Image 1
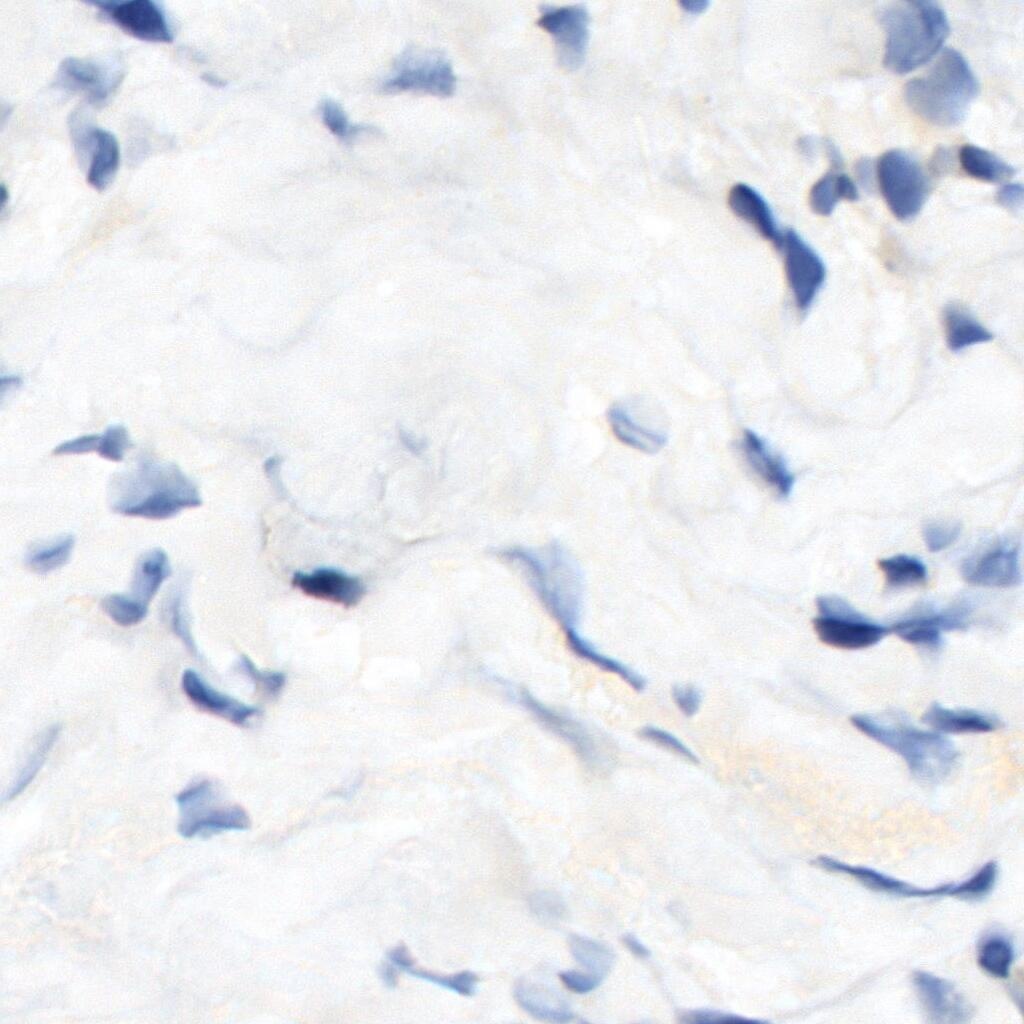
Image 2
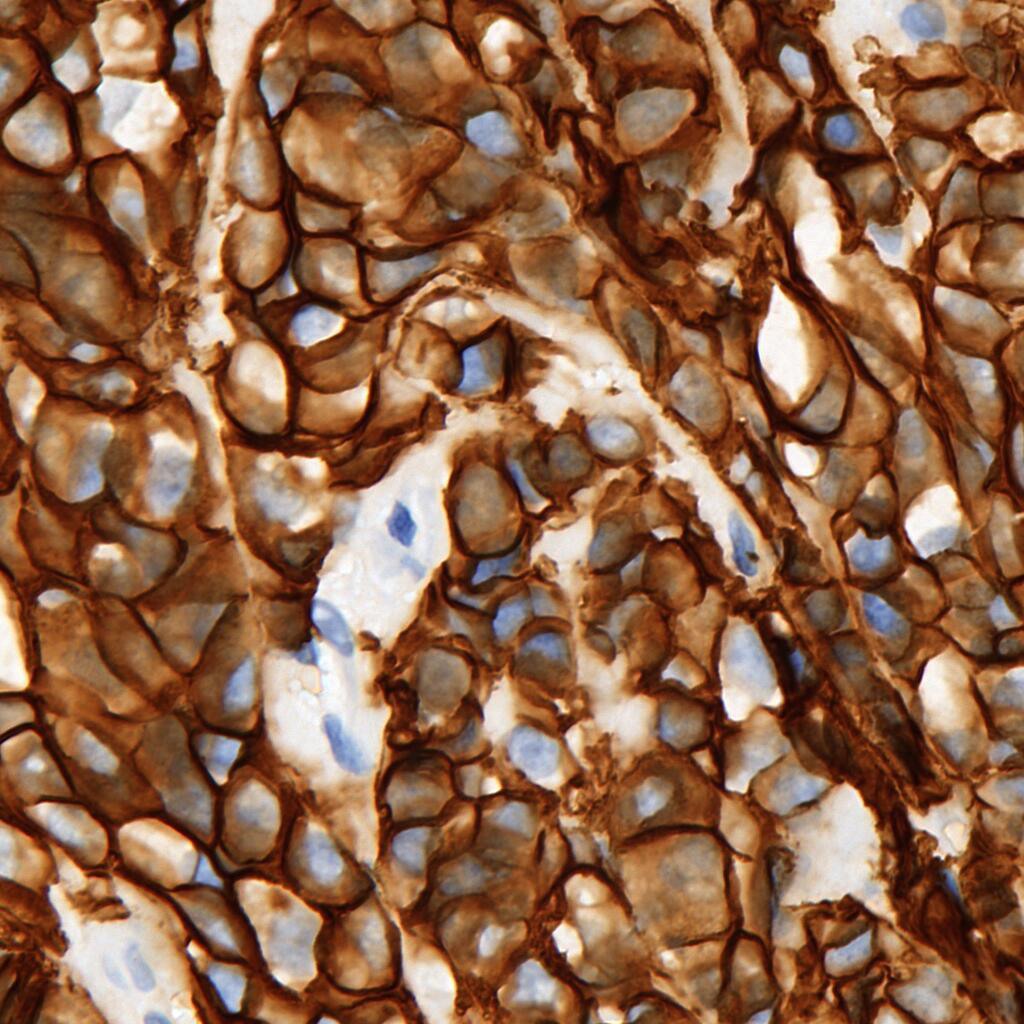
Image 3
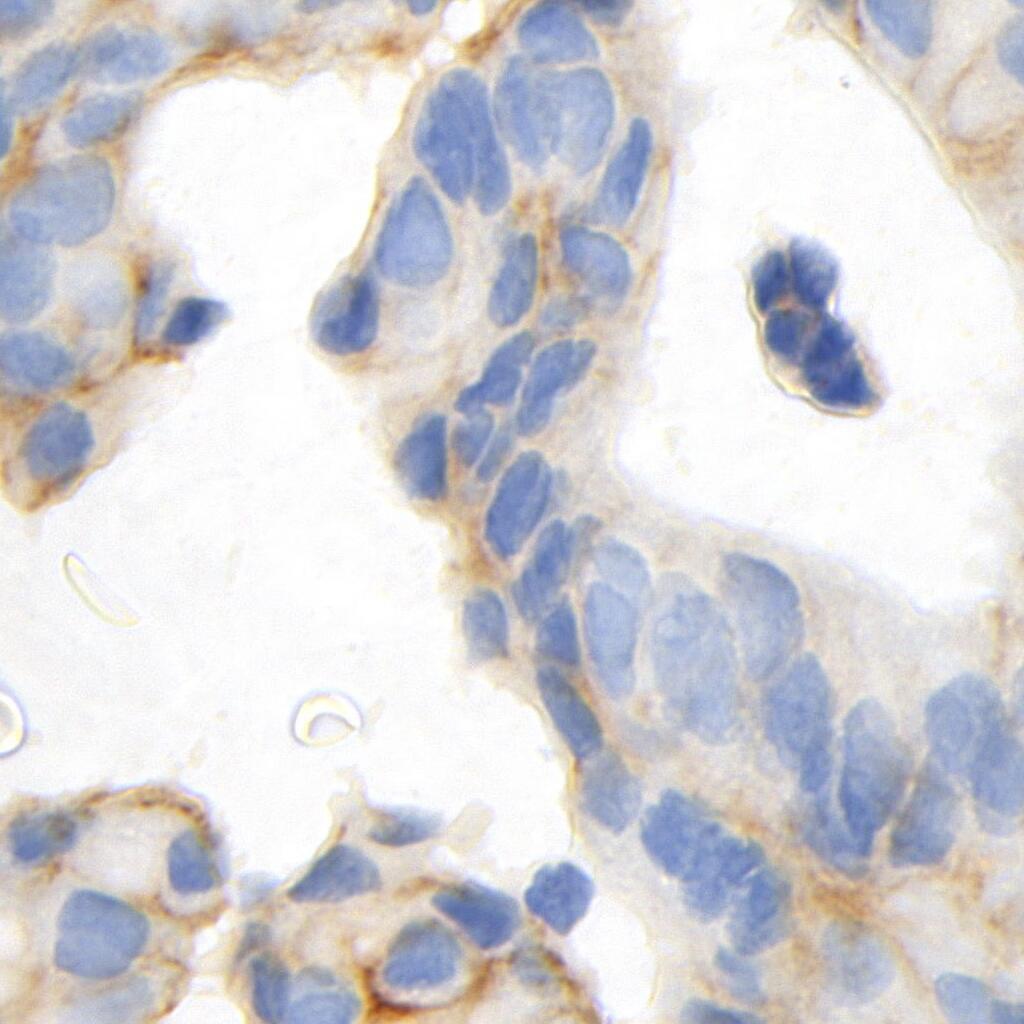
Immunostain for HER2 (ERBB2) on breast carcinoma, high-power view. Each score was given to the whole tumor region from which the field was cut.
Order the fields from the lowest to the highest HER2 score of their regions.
Image 1 (0), Image 3 (1+), Image 2 (3+).
Image 1: negative.
Image 2: positive.
Image 3: negative.